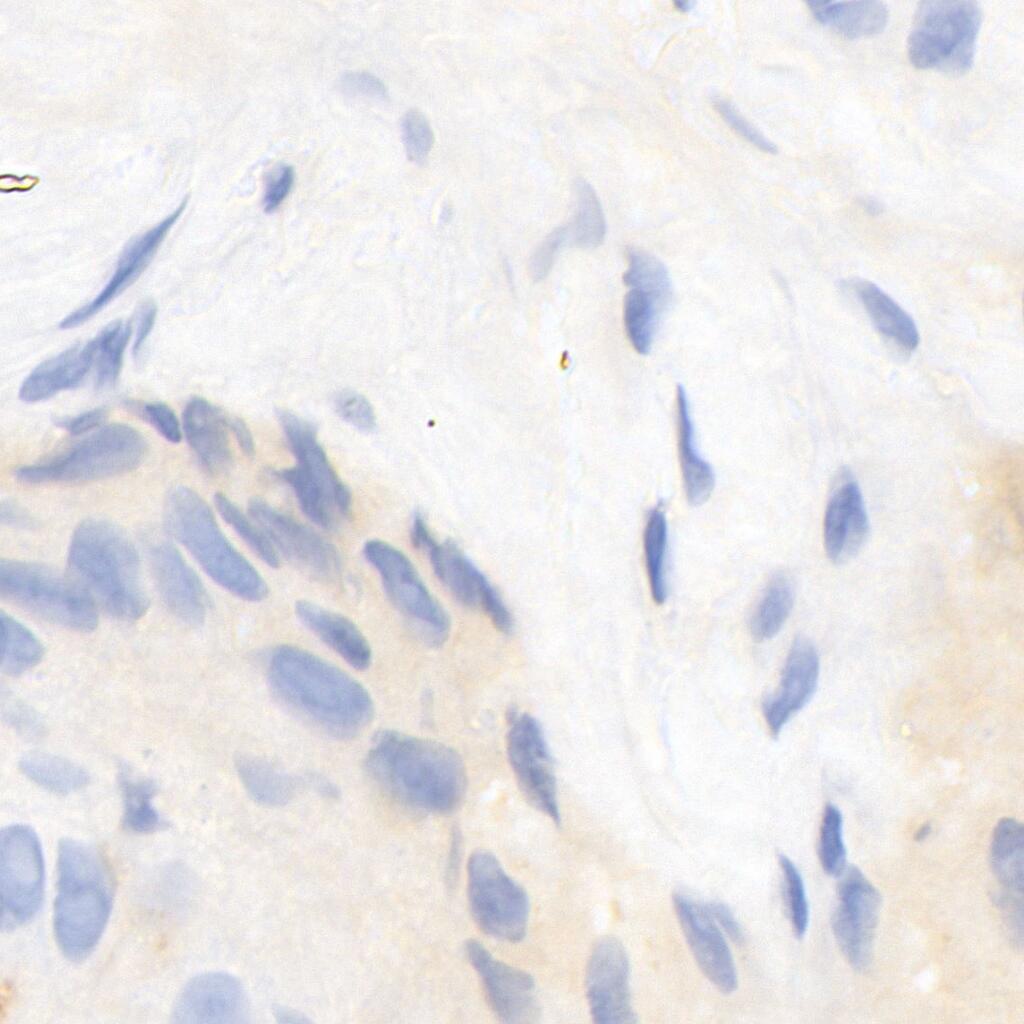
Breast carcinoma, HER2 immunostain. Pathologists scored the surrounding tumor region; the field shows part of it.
IHC score of the tumor region: 0 (negative).